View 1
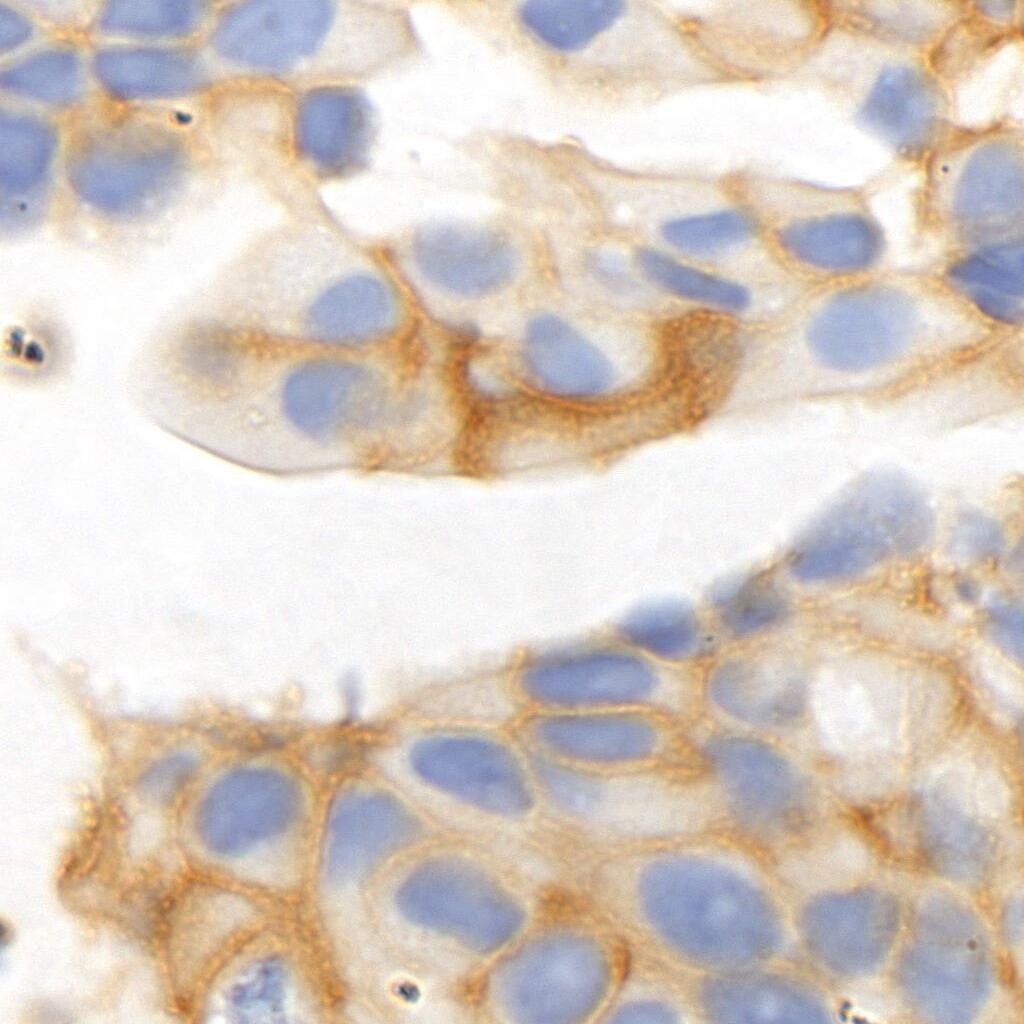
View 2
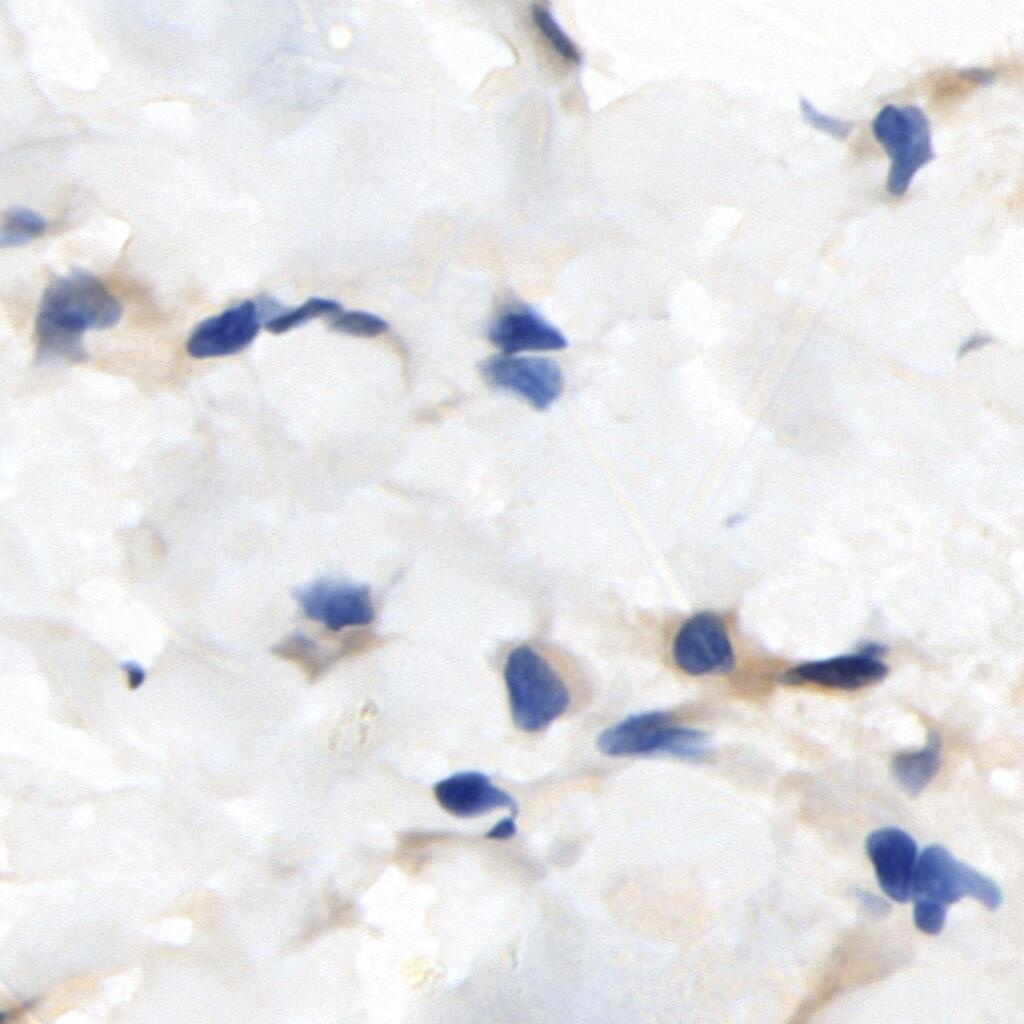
HER2 IHC of a breast tumor.
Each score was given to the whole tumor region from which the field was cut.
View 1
{"region_her2_score": "2+", "interpretation": "equivocal"}
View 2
{"region_her2_score": "0", "interpretation": "negative"}